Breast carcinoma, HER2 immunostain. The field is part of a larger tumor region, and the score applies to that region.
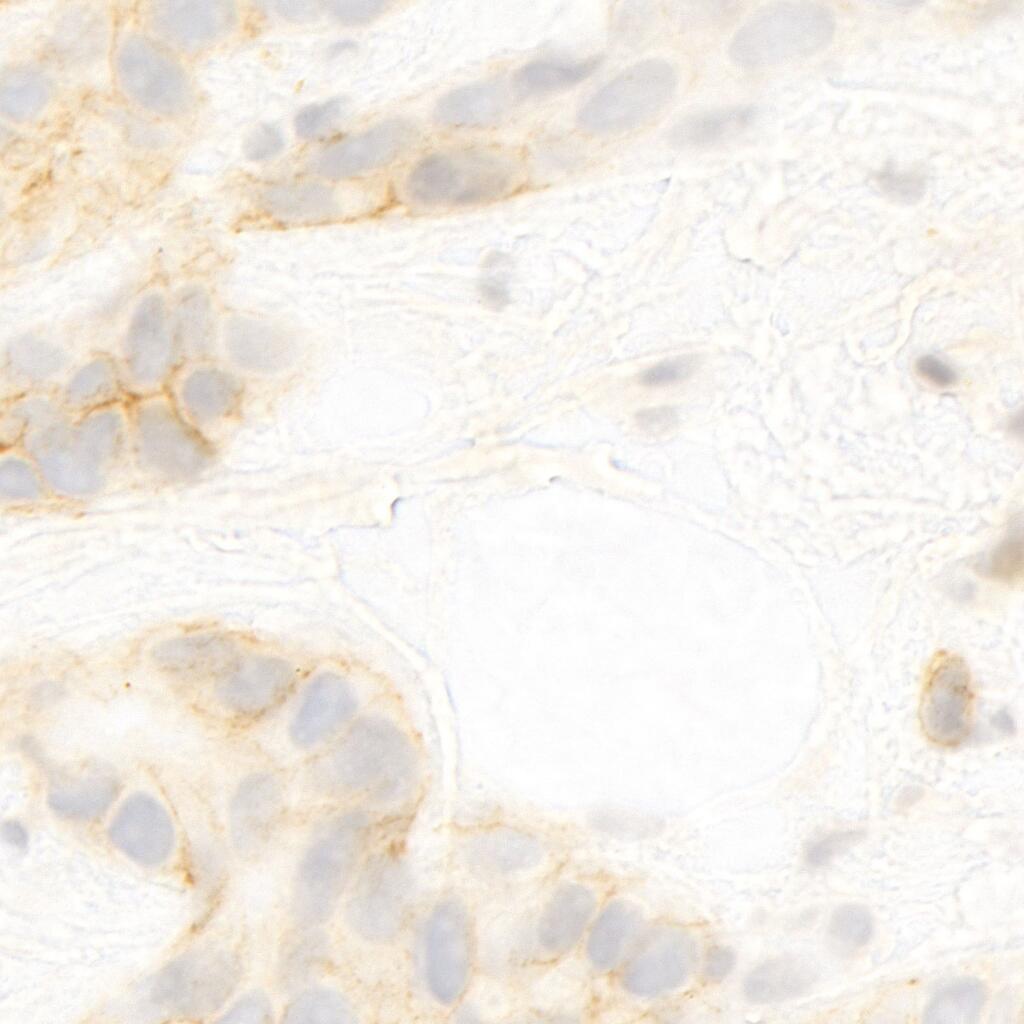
The region scores 1+, which is negative.